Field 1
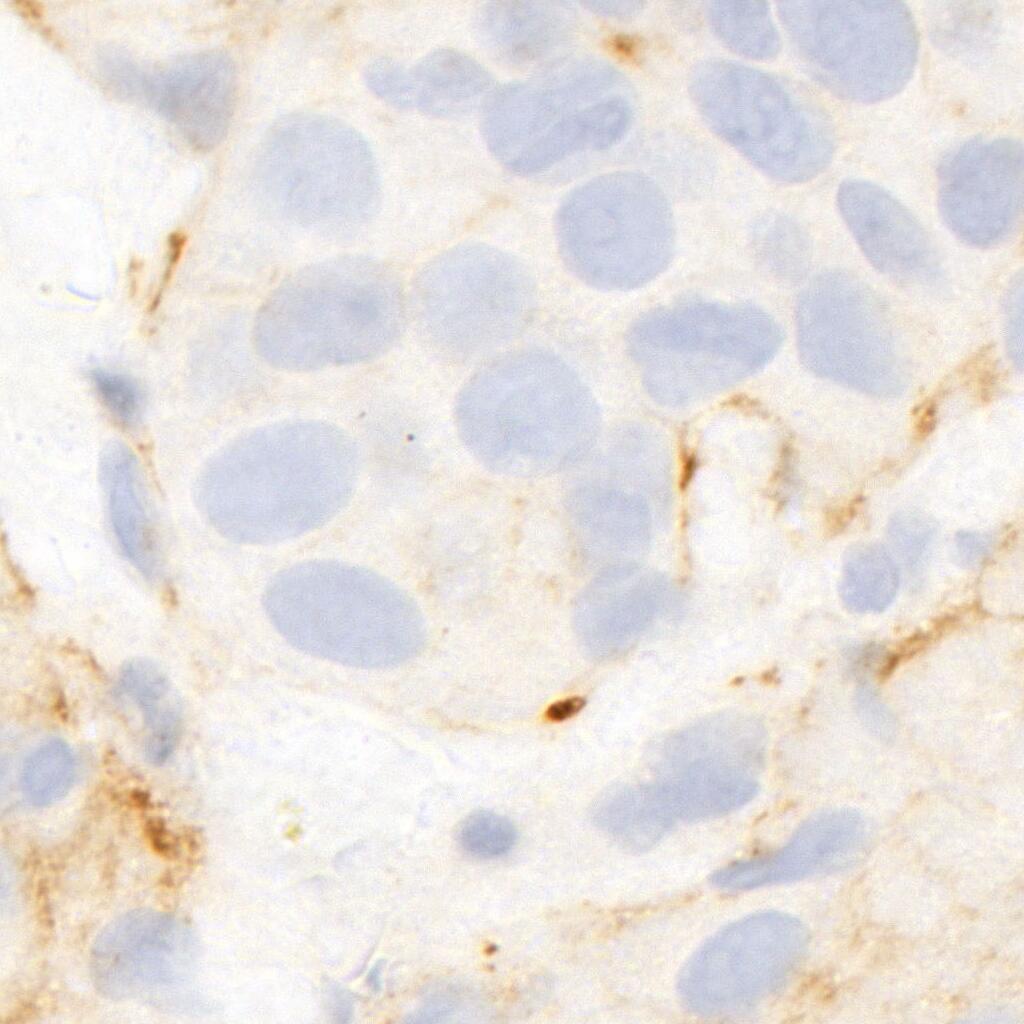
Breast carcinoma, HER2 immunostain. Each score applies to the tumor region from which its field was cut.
Region's HER2 IHC score: 1+ (negative).
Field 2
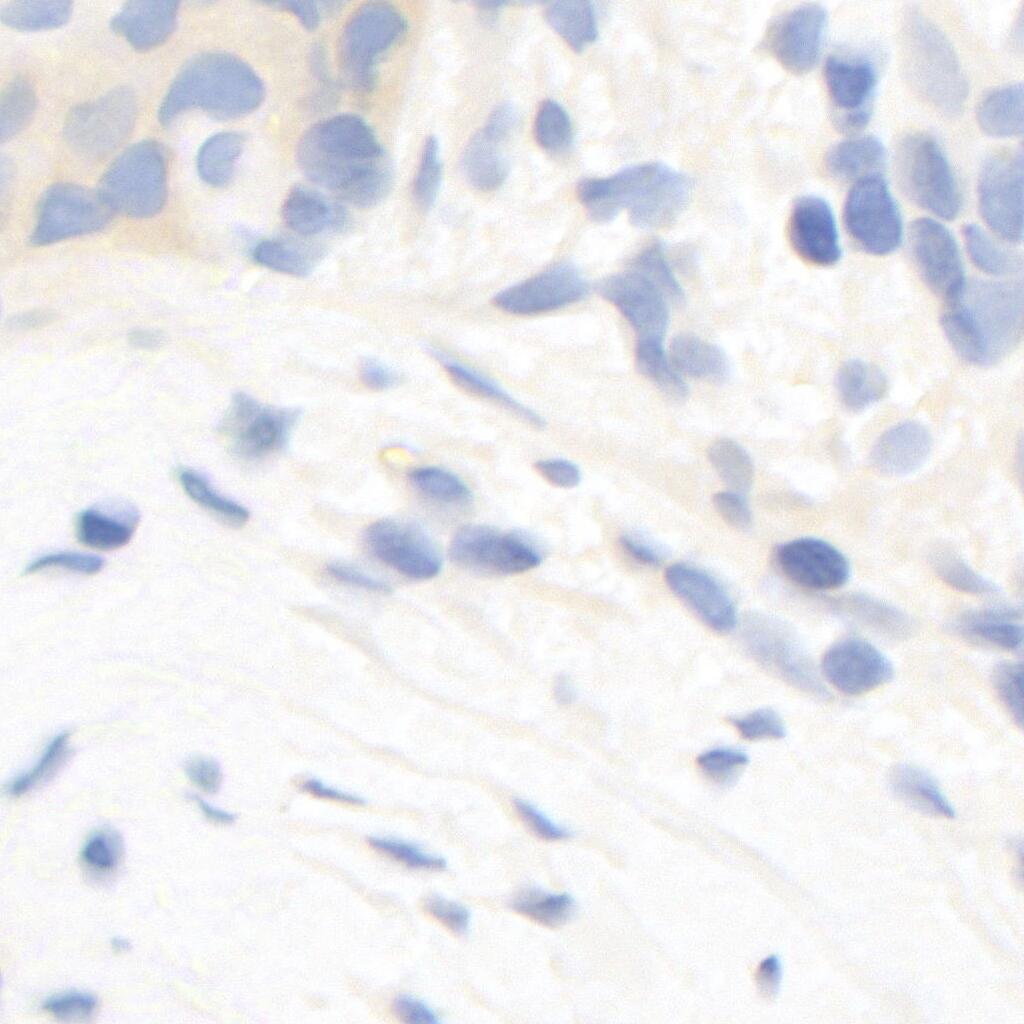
The region is negative for HER2 by immunohistochemistry (score 0).
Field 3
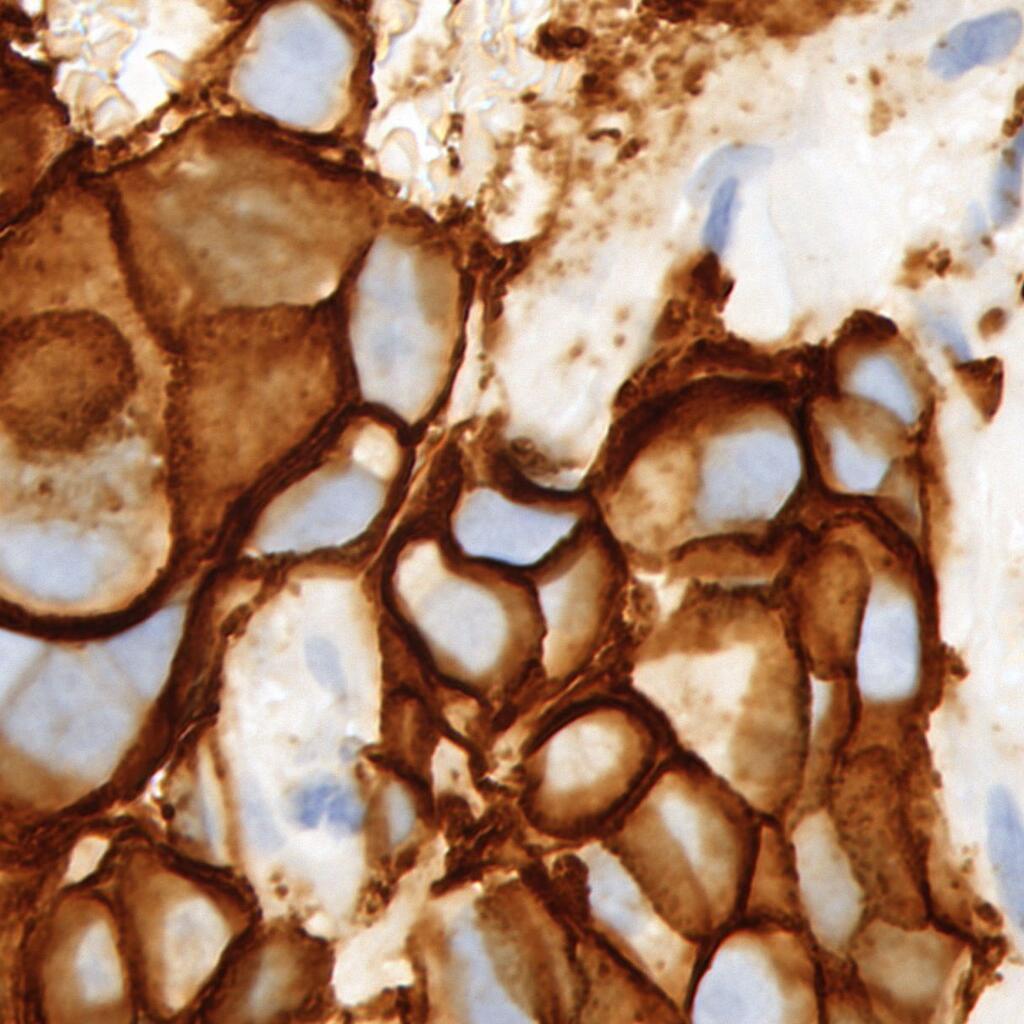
IHC score of the tumor region: 3+ (positive).
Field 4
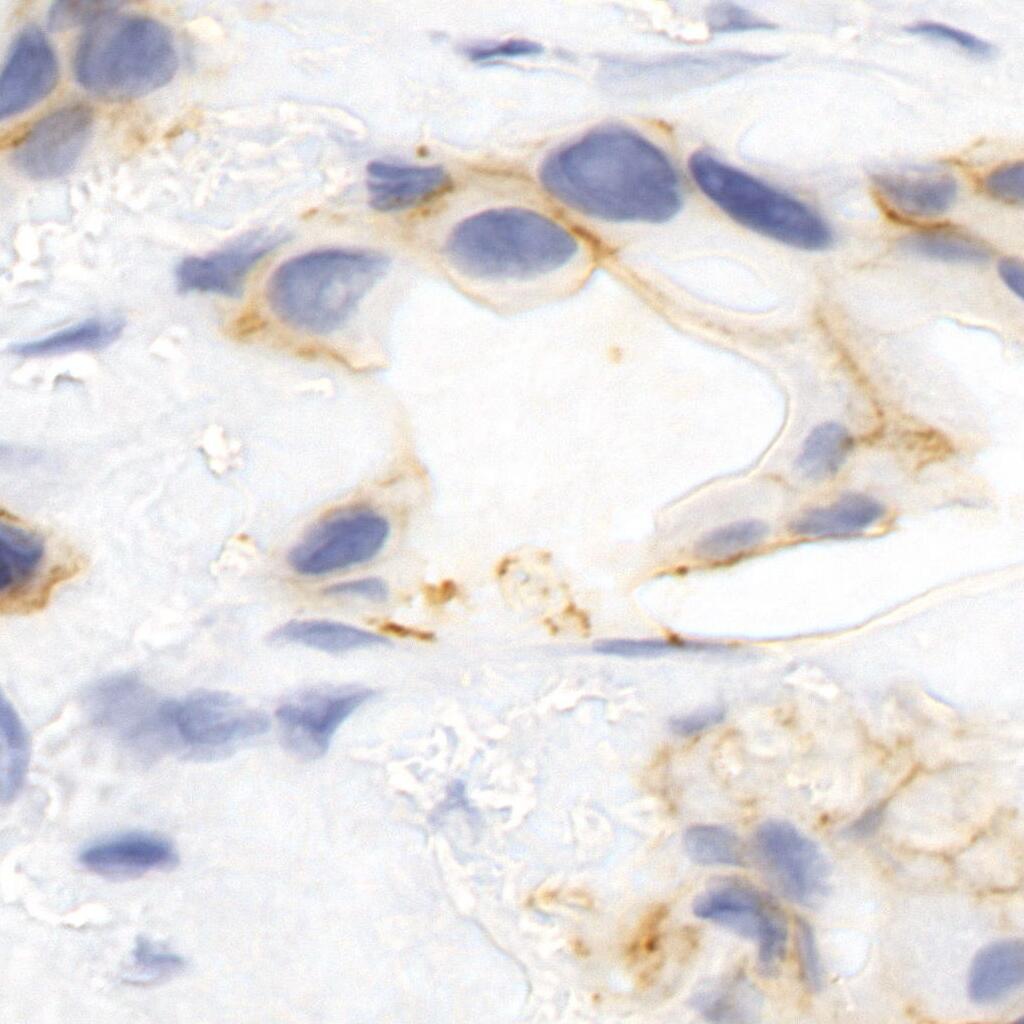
Region's HER2 IHC score: 1+, negative.